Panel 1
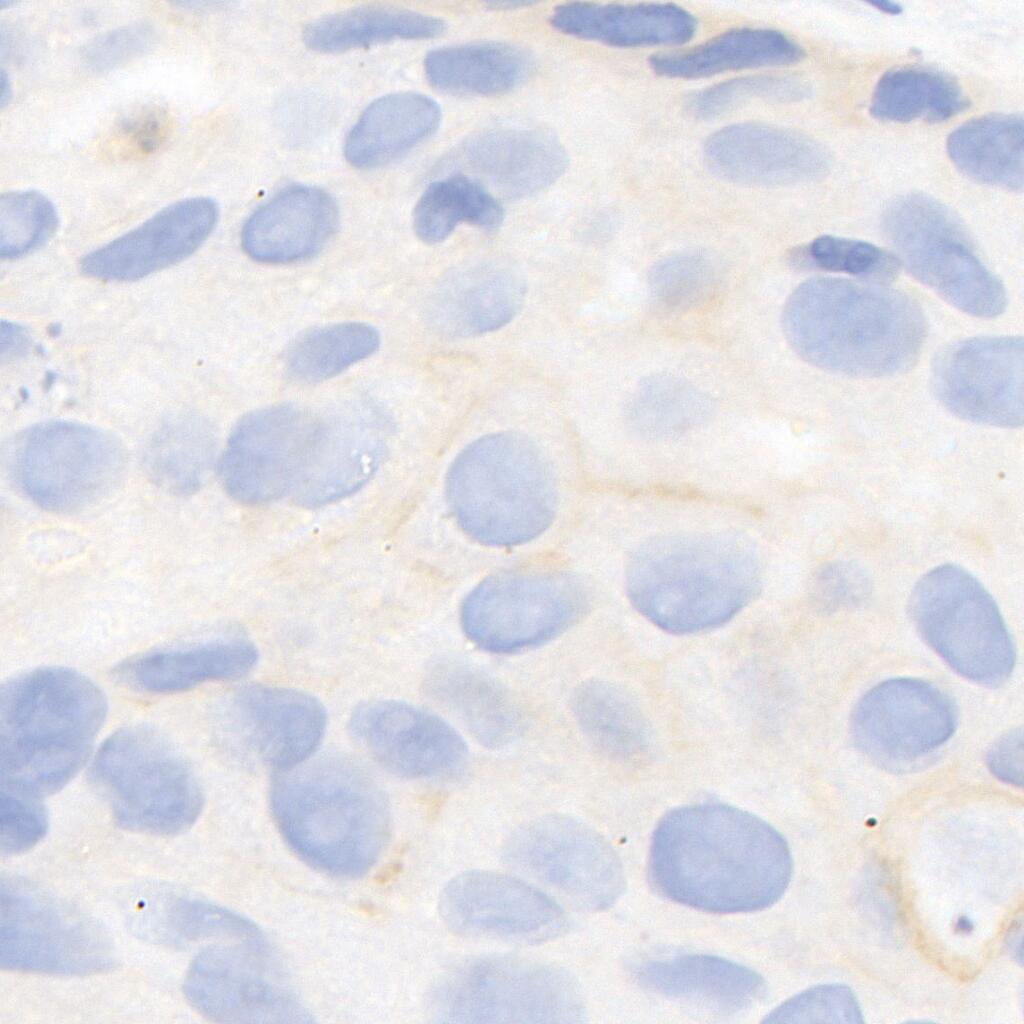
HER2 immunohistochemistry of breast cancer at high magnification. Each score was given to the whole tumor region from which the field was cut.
{"region_her2_ihc_score": "0", "interpretation": "negative"}
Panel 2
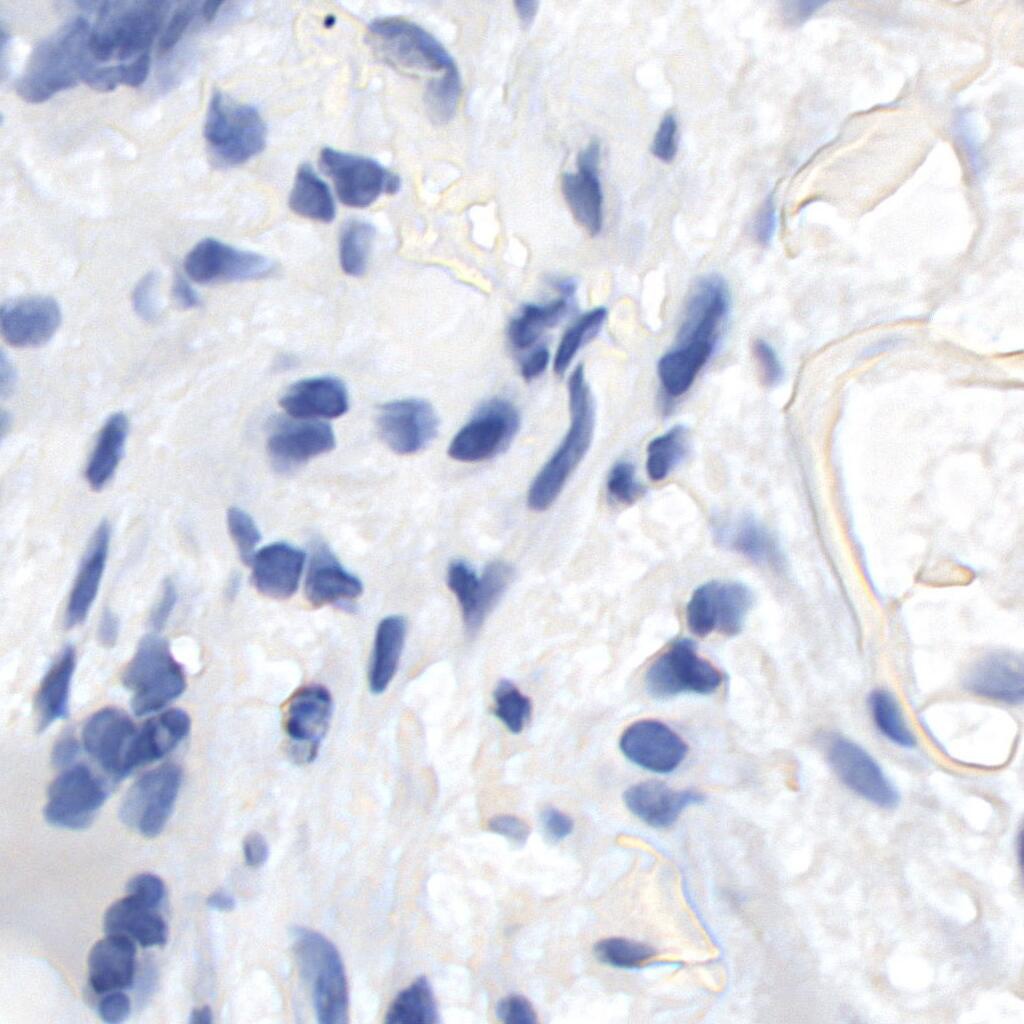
{"region_her2_score": "0", "interpretation": "negative"}